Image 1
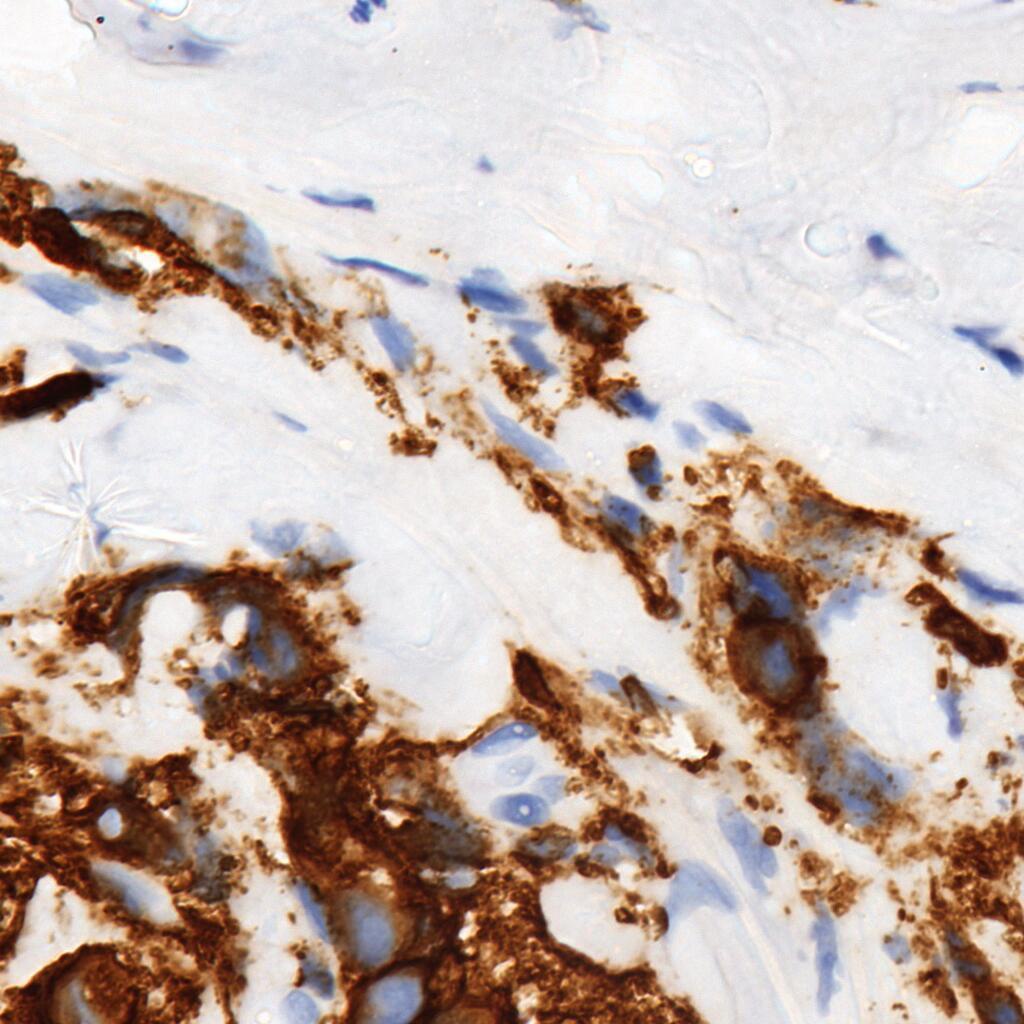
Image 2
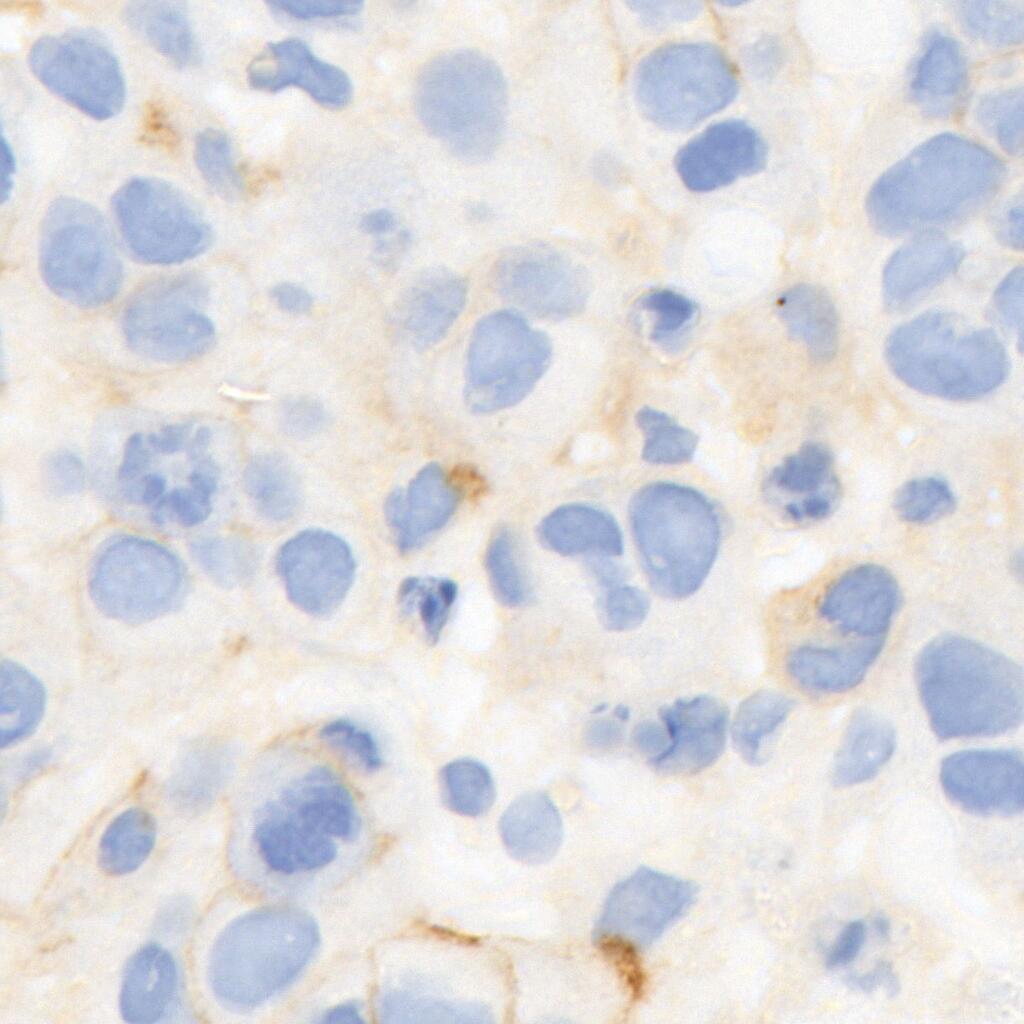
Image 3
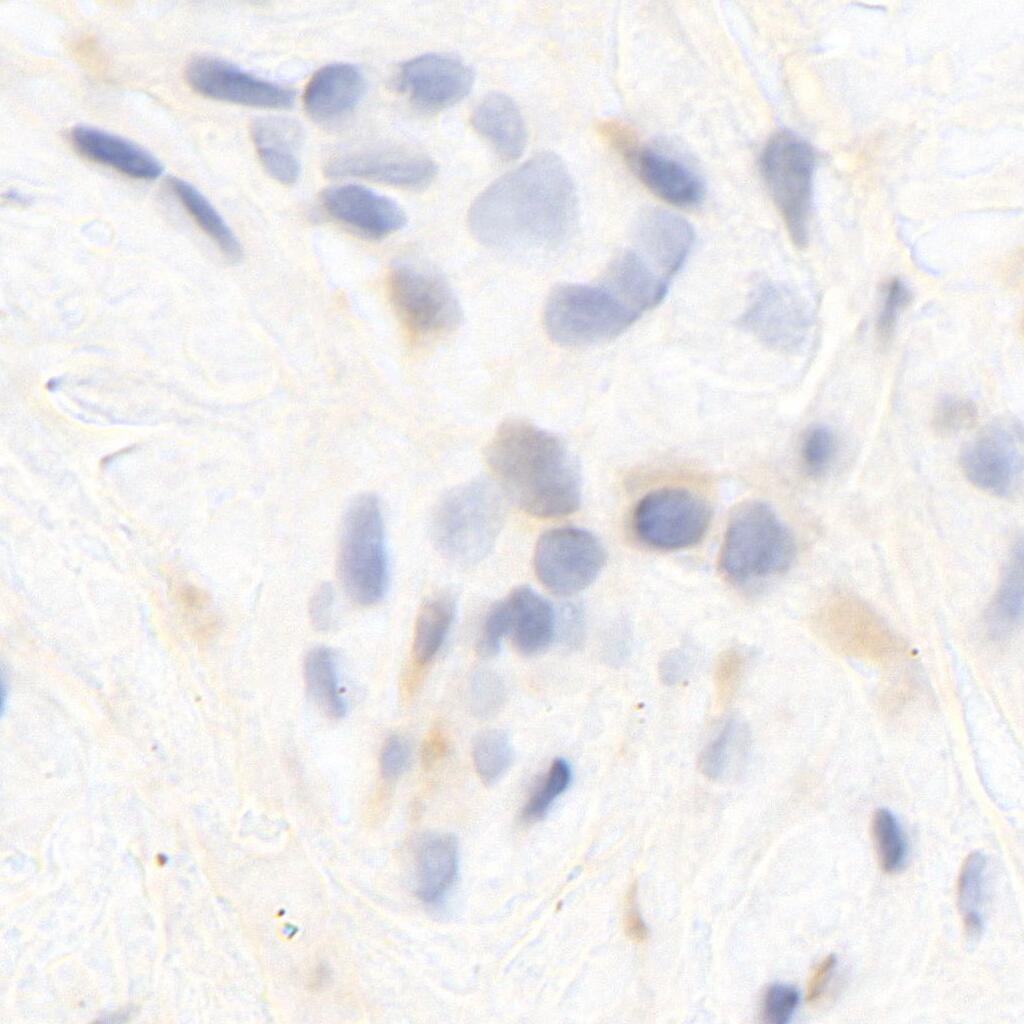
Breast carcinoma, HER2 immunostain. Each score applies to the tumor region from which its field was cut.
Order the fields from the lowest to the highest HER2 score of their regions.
Image 3 (0), Image 2 (1+), Image 1 (3+).
Image 1: positive.
Image 2: negative.
Image 3: negative.